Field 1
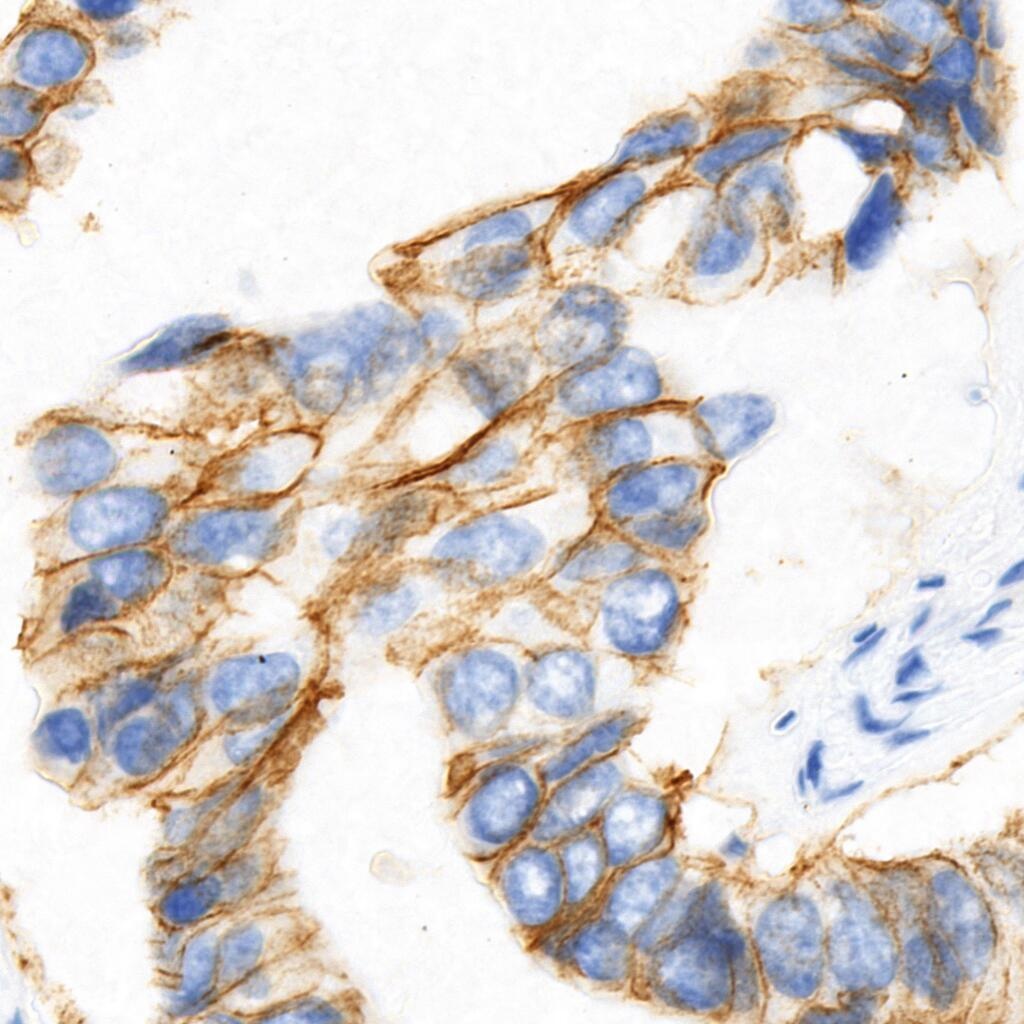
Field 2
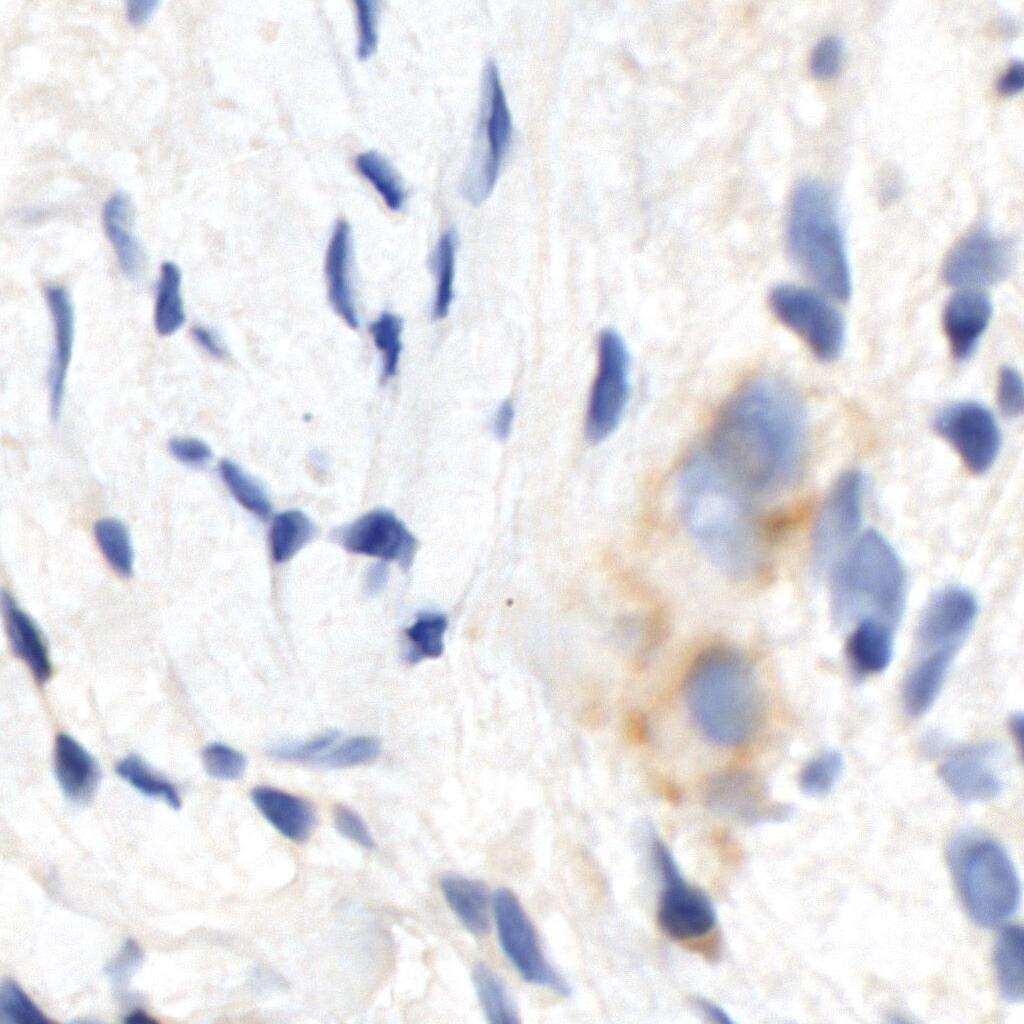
HER2 immunohistochemistry of breast cancer at high magnification.
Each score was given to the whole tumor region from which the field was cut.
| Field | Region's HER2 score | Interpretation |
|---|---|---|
| 1 | 2+ | equivocal |
| 2 | 0 | negative |